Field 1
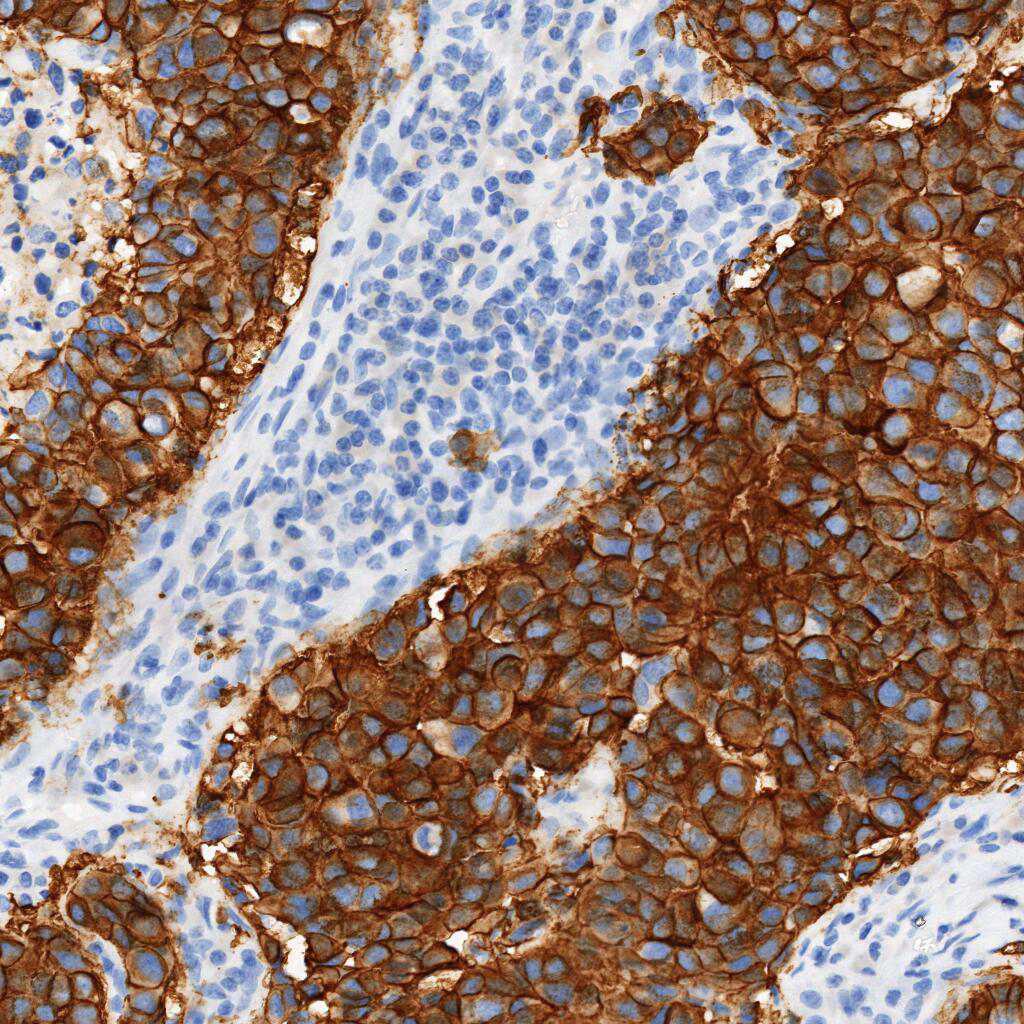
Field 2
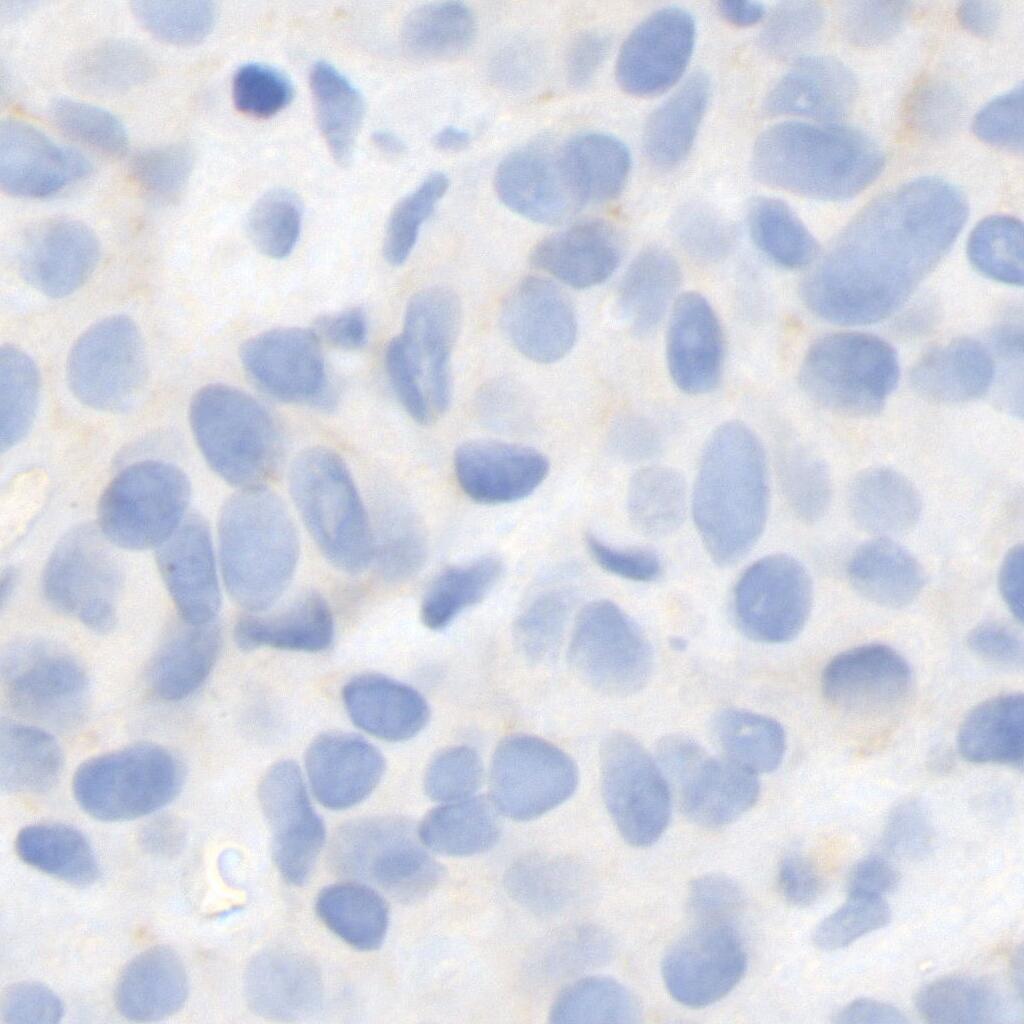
Immunostain for HER2 (ERBB2) on breast carcinoma, high-power view.
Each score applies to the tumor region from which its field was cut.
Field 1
HER2 score of the region: 3+
Interpretation: positive
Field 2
HER2 score of the region: 0
Interpretation: negative